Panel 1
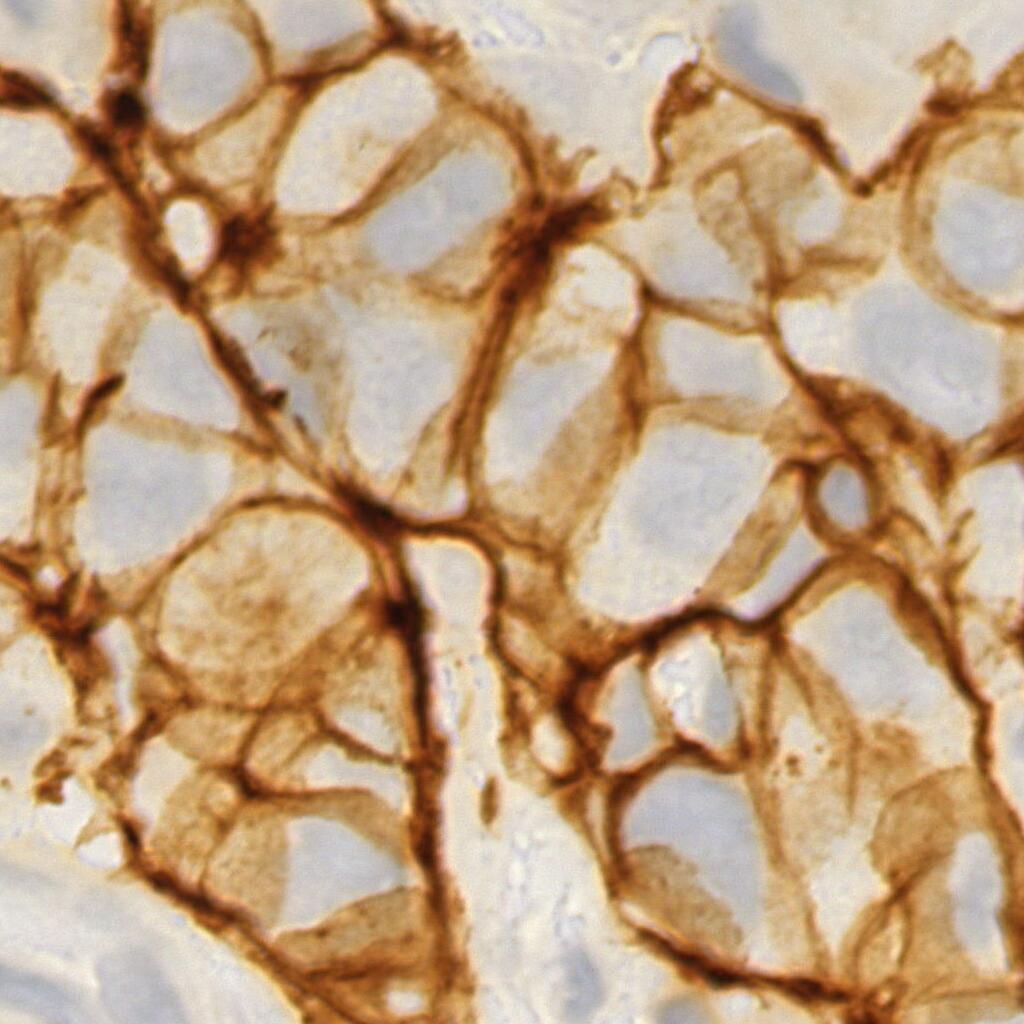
Breast carcinoma, HER2 immunostain.
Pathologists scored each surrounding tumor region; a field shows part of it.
IHC score of the tumor region: 3+
Interpretation: positive
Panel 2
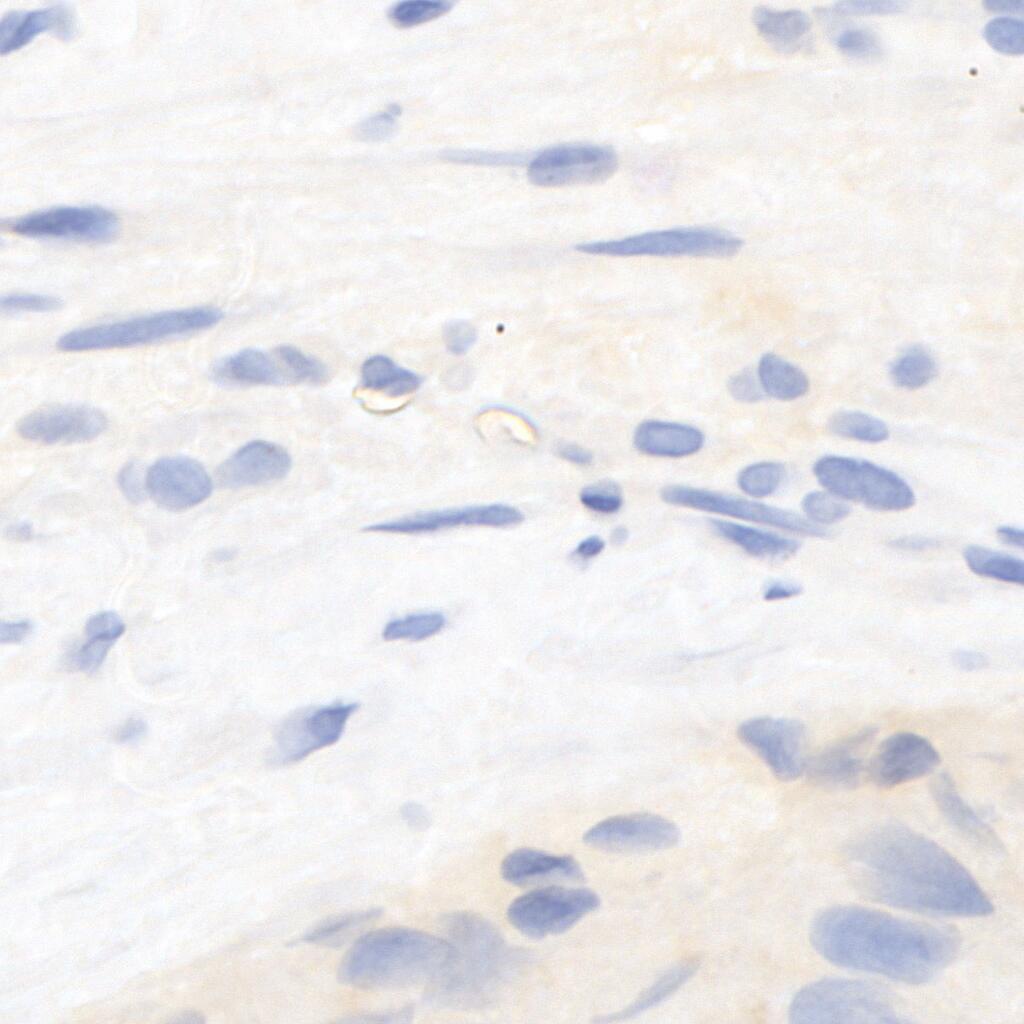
Region's HER2 IHC score: 0
Interpretation: negative